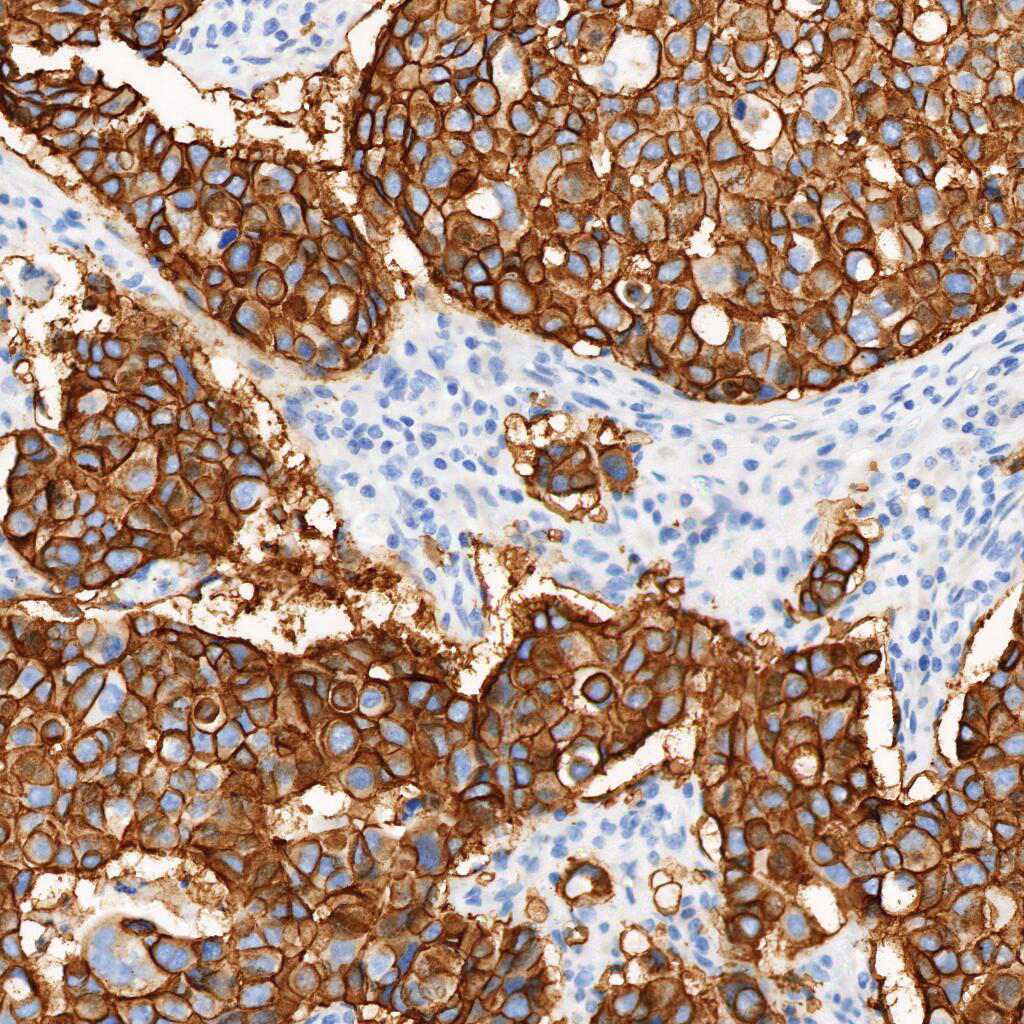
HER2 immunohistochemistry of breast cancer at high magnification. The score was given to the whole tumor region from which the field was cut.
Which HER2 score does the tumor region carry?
Region's HER2 IHC score: 3+ (positive).